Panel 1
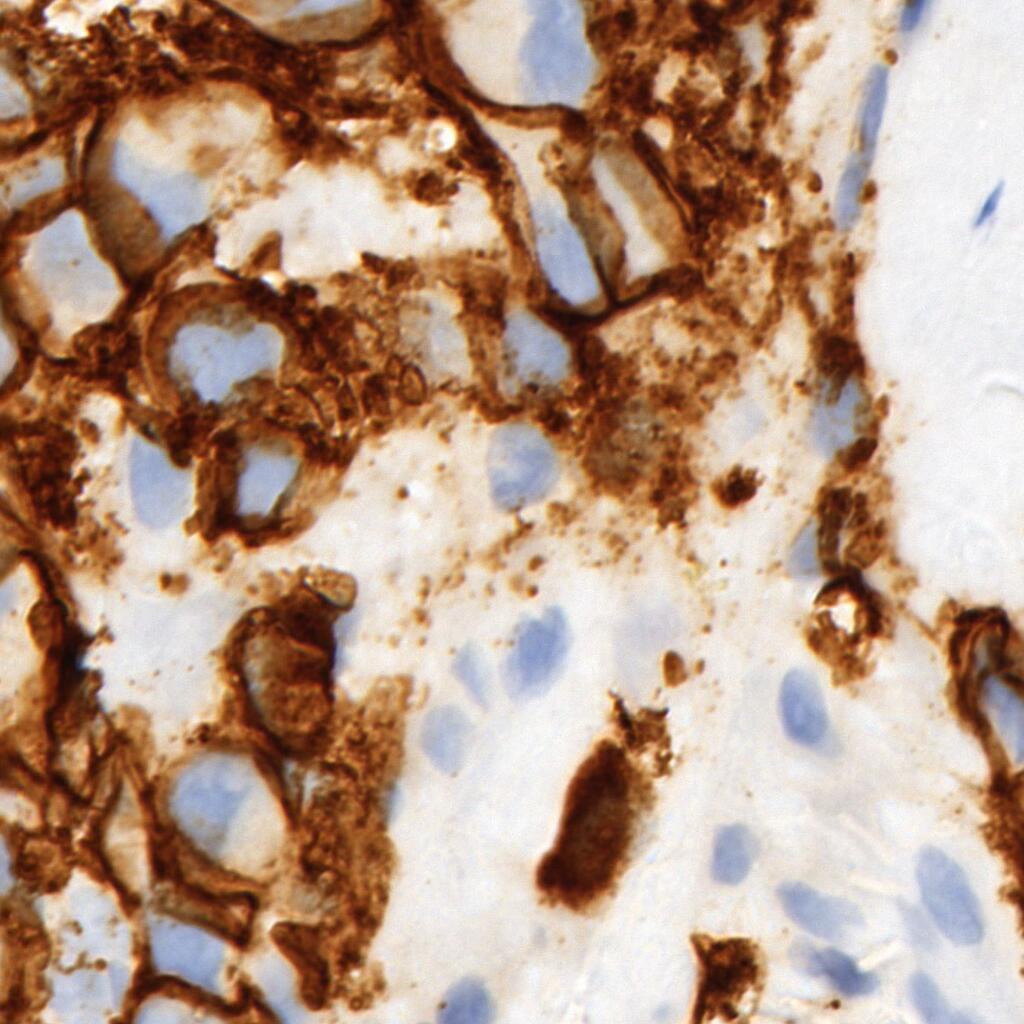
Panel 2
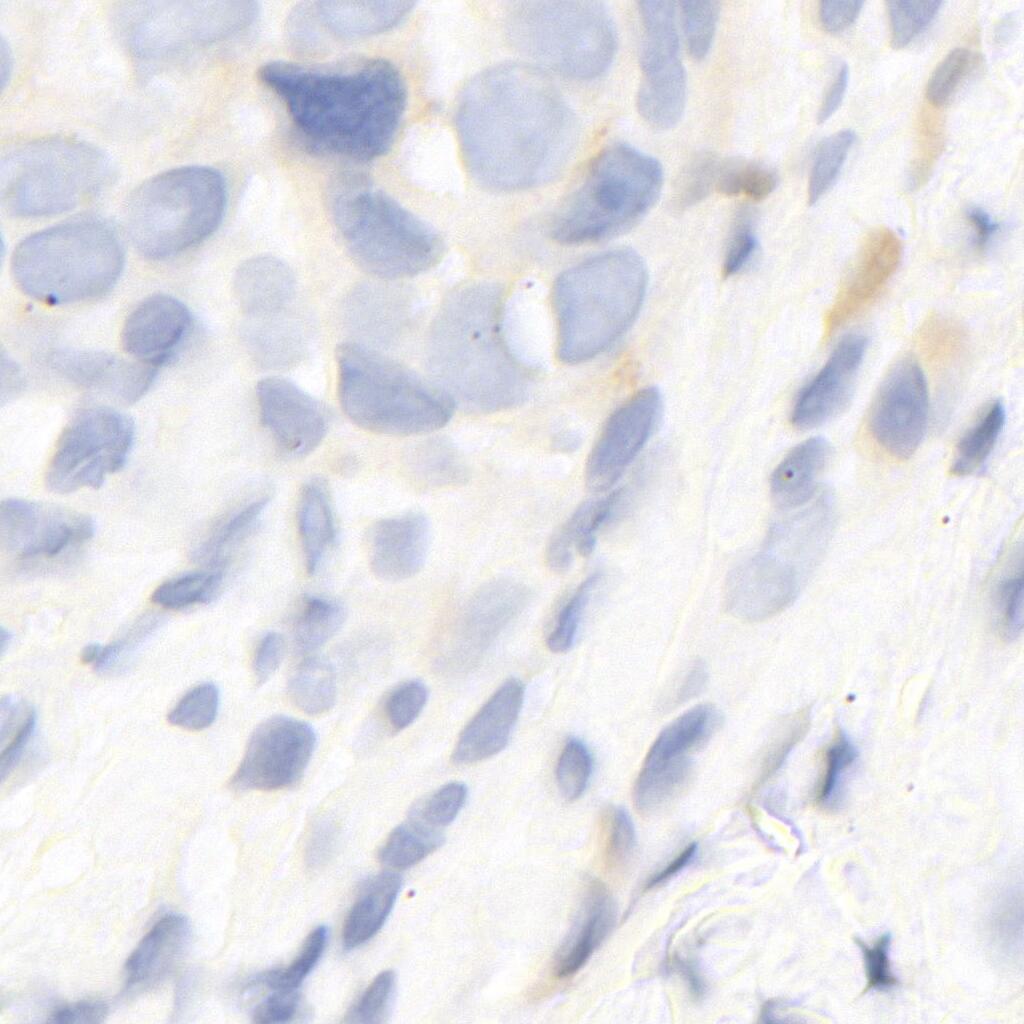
Breast cancer tissue stained for HER2.
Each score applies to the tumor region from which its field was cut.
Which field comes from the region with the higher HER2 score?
The region of Panel 1 (3+) scores higher than the region of Panel 2 (0).
Panel 1: positive.
Panel 2: negative.